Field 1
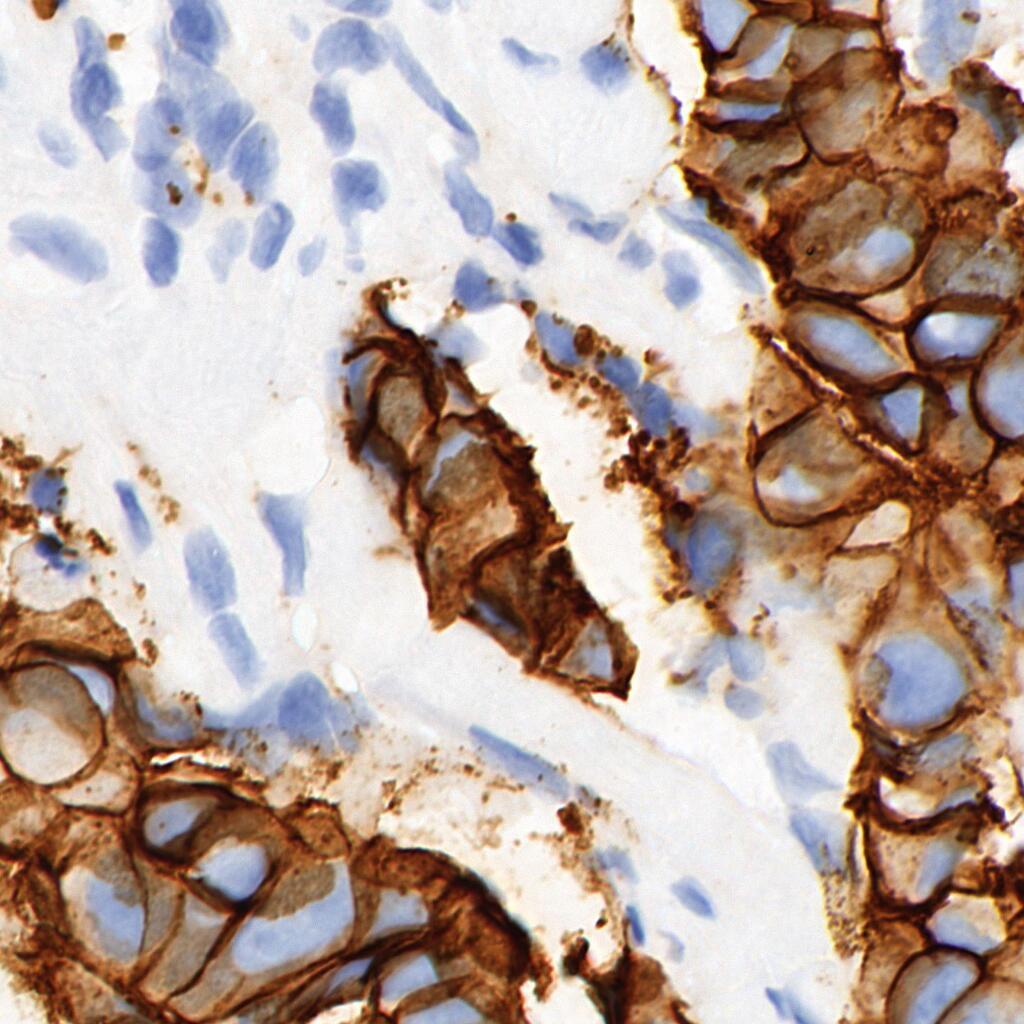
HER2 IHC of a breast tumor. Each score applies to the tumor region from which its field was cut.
Region's HER2 IHC score: 3+
Interpretation: positive
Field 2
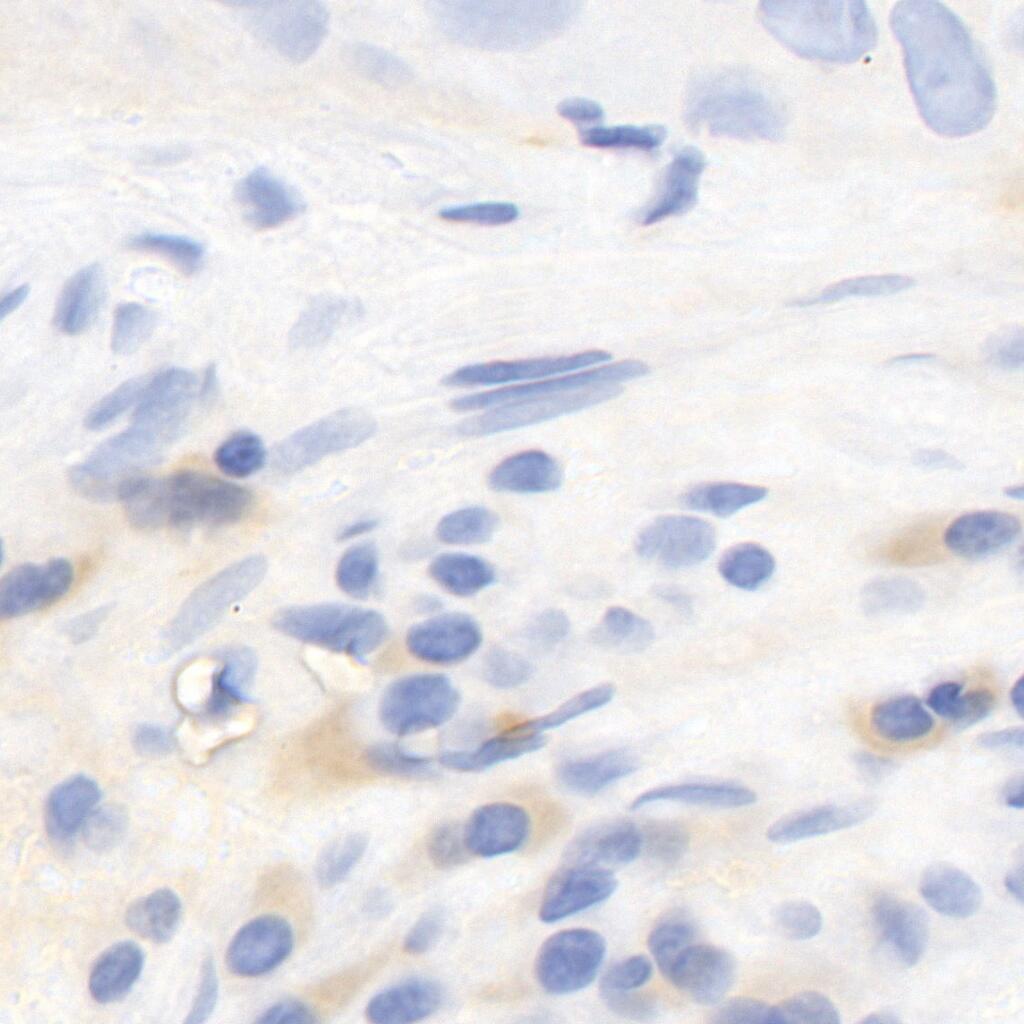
Region's HER2 IHC score: 0
Interpretation: negative
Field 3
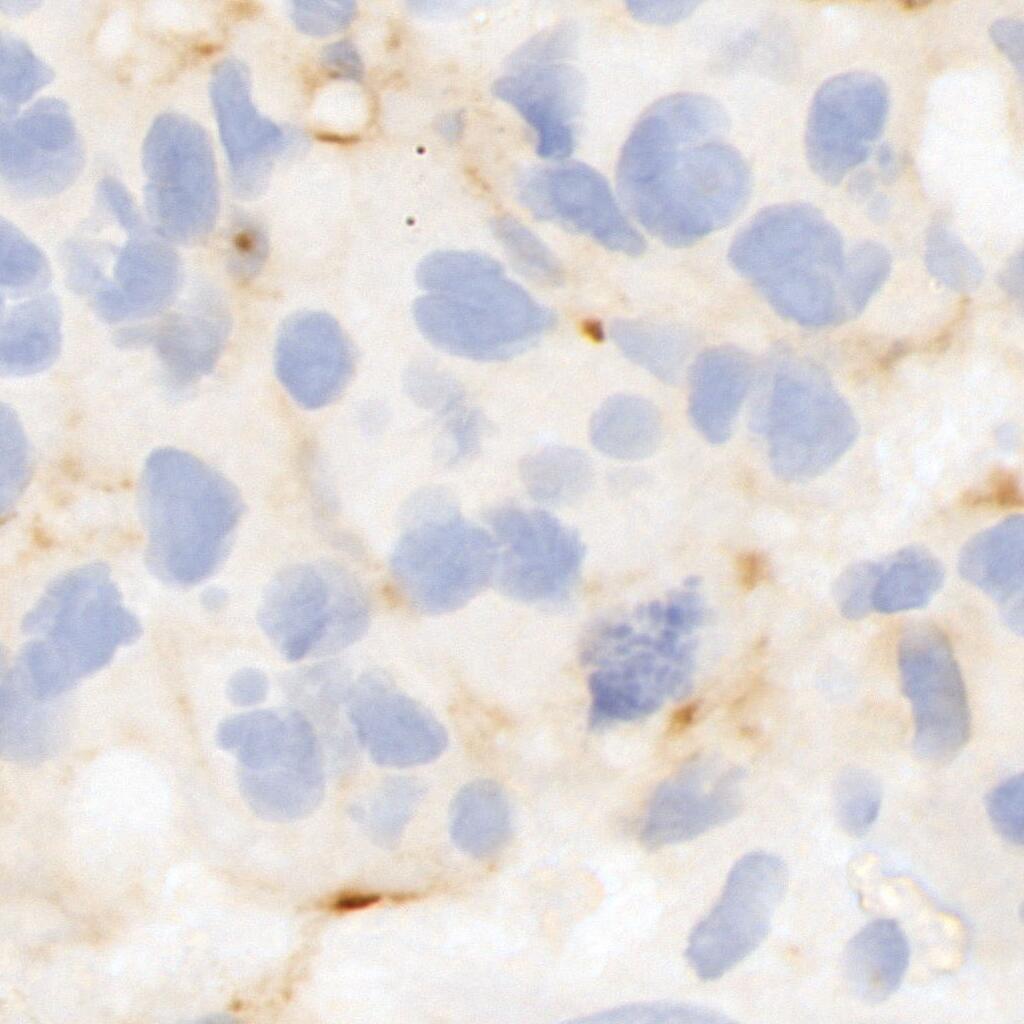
IHC score of the tumor region: 1+
Interpretation: negative